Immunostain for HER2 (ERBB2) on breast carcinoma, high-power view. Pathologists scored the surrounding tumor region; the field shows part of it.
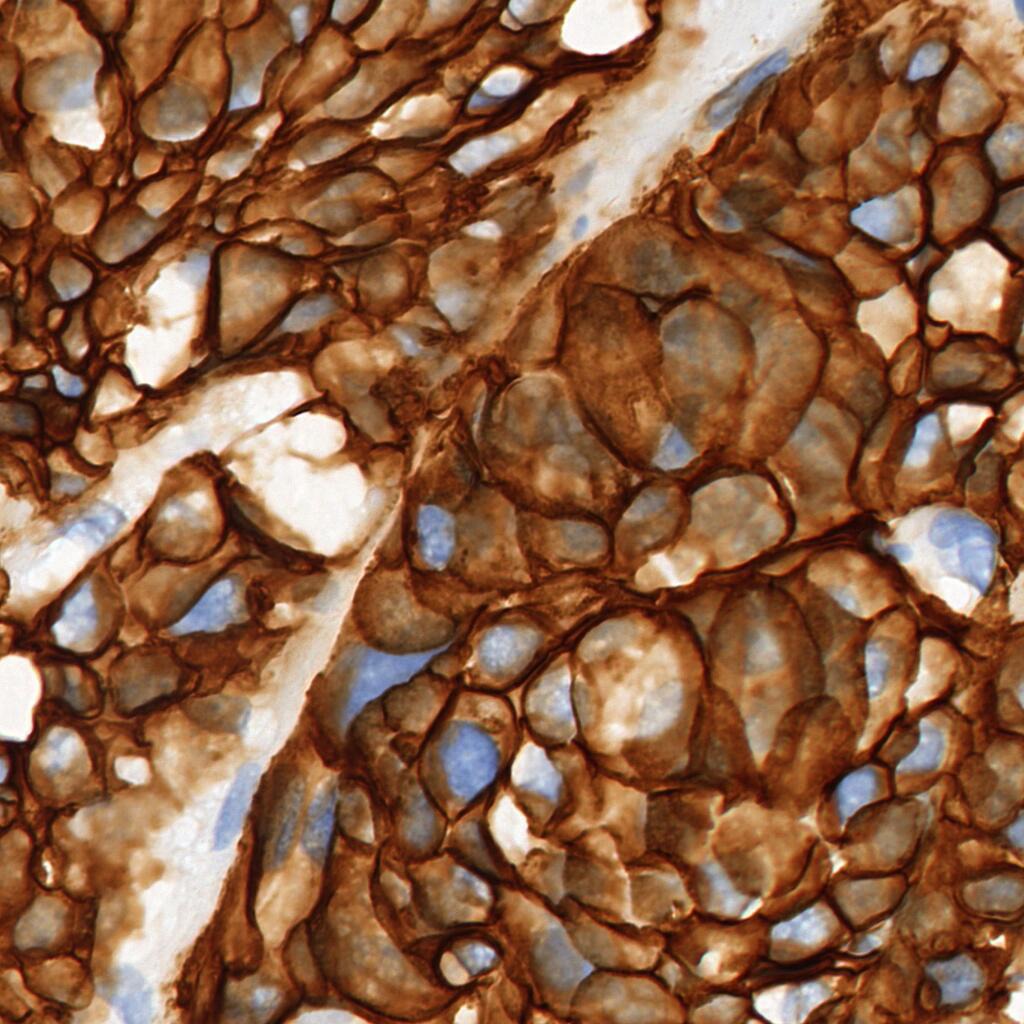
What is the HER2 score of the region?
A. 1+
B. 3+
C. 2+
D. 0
B. 3+